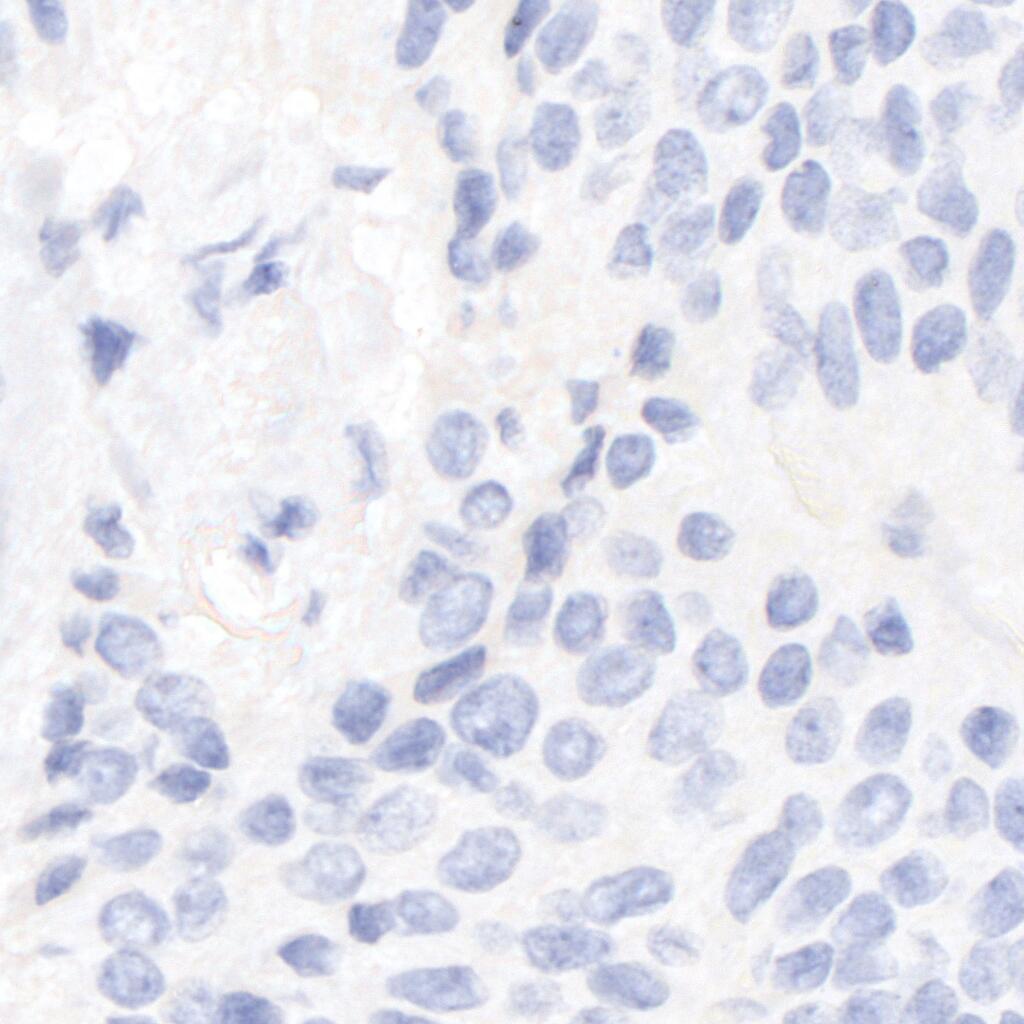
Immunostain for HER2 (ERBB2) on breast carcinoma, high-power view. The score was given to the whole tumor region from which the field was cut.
HER2 score of the region: 0
Interpretation: negative